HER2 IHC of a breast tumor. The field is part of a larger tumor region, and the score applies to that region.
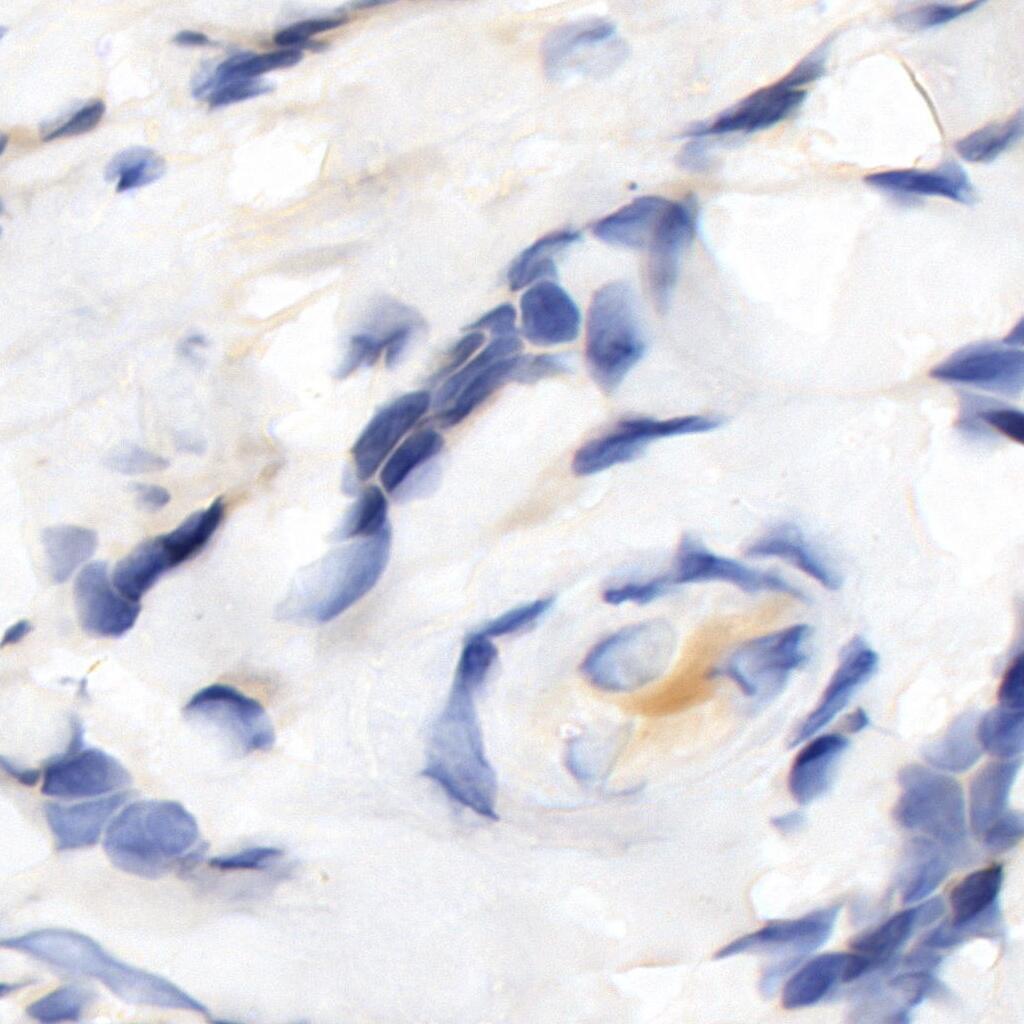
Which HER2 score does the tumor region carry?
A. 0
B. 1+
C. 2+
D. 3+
A. 0